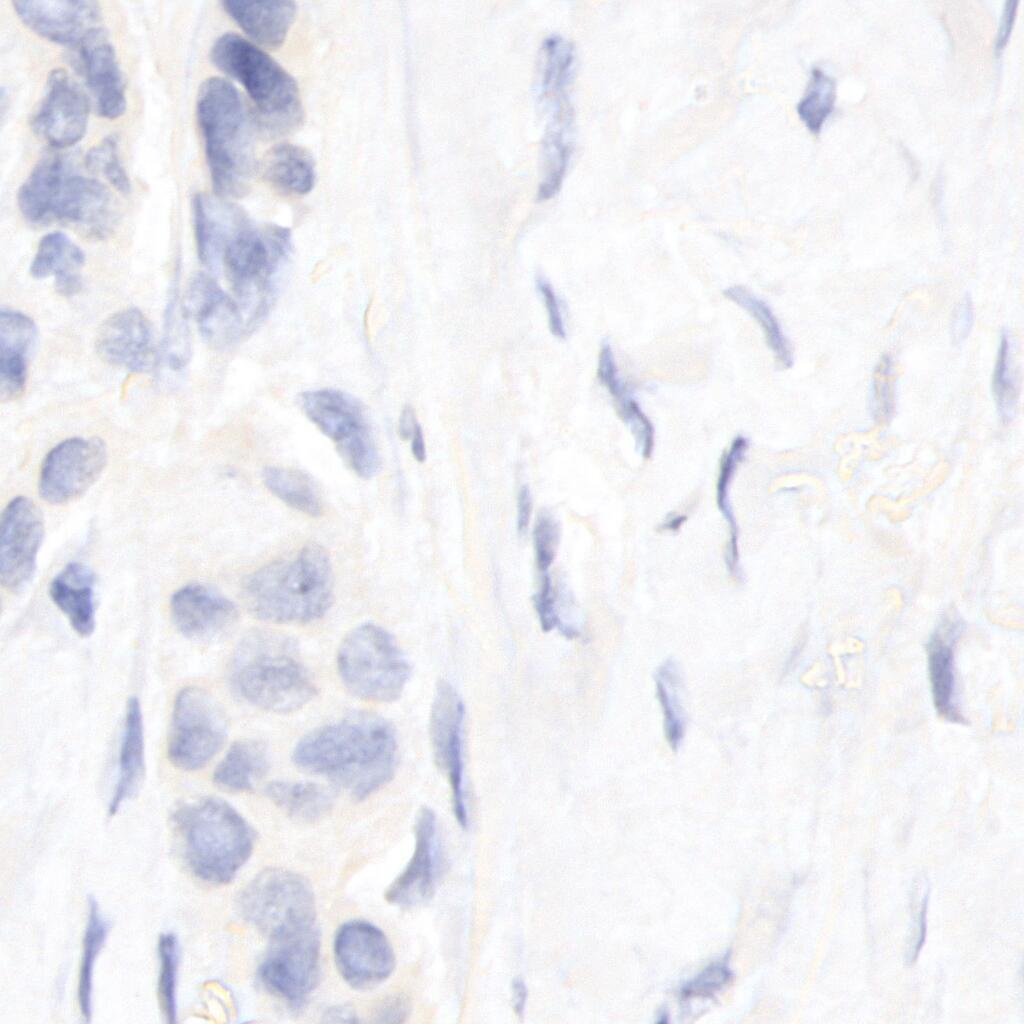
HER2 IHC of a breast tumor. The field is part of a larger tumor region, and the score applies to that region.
The region scores 0, which is negative.